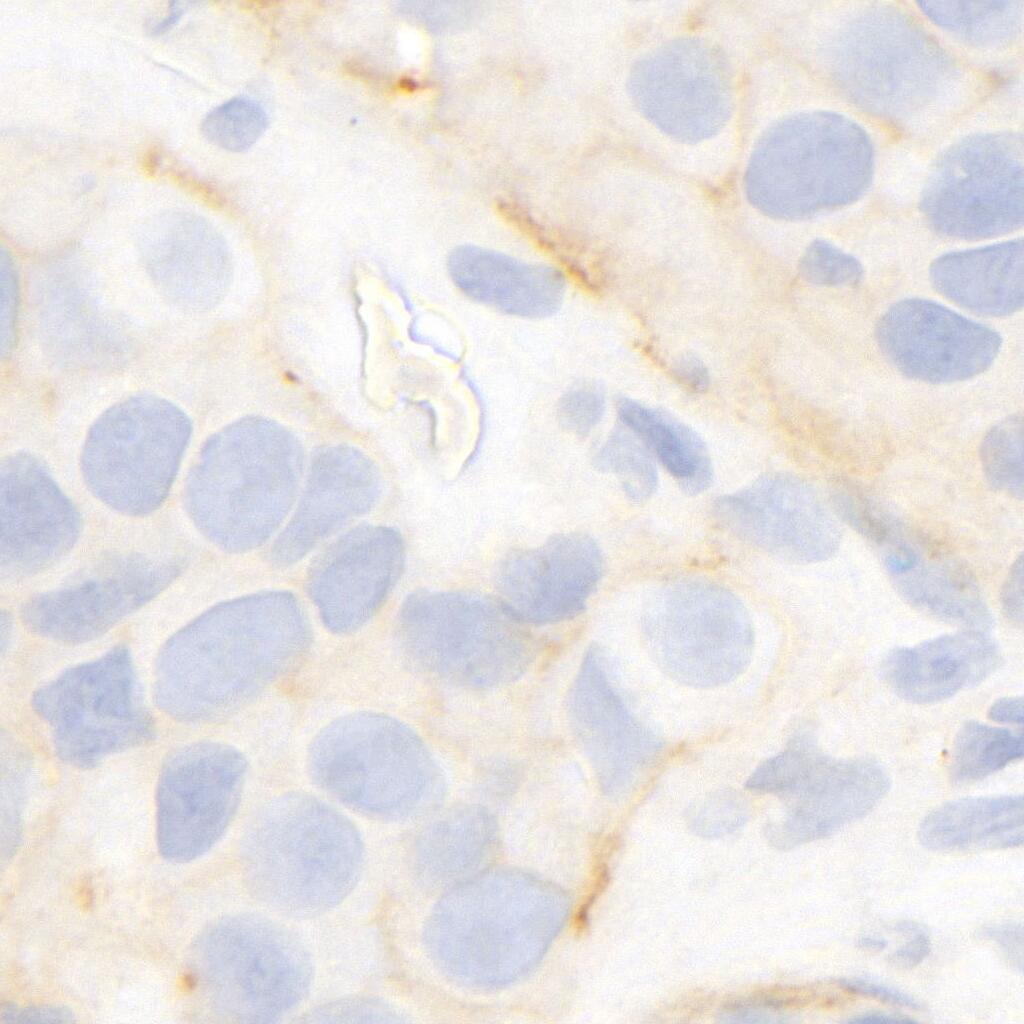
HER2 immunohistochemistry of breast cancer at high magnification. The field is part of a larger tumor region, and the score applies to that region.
IHC score of the tumor region: 1+
Interpretation: negative